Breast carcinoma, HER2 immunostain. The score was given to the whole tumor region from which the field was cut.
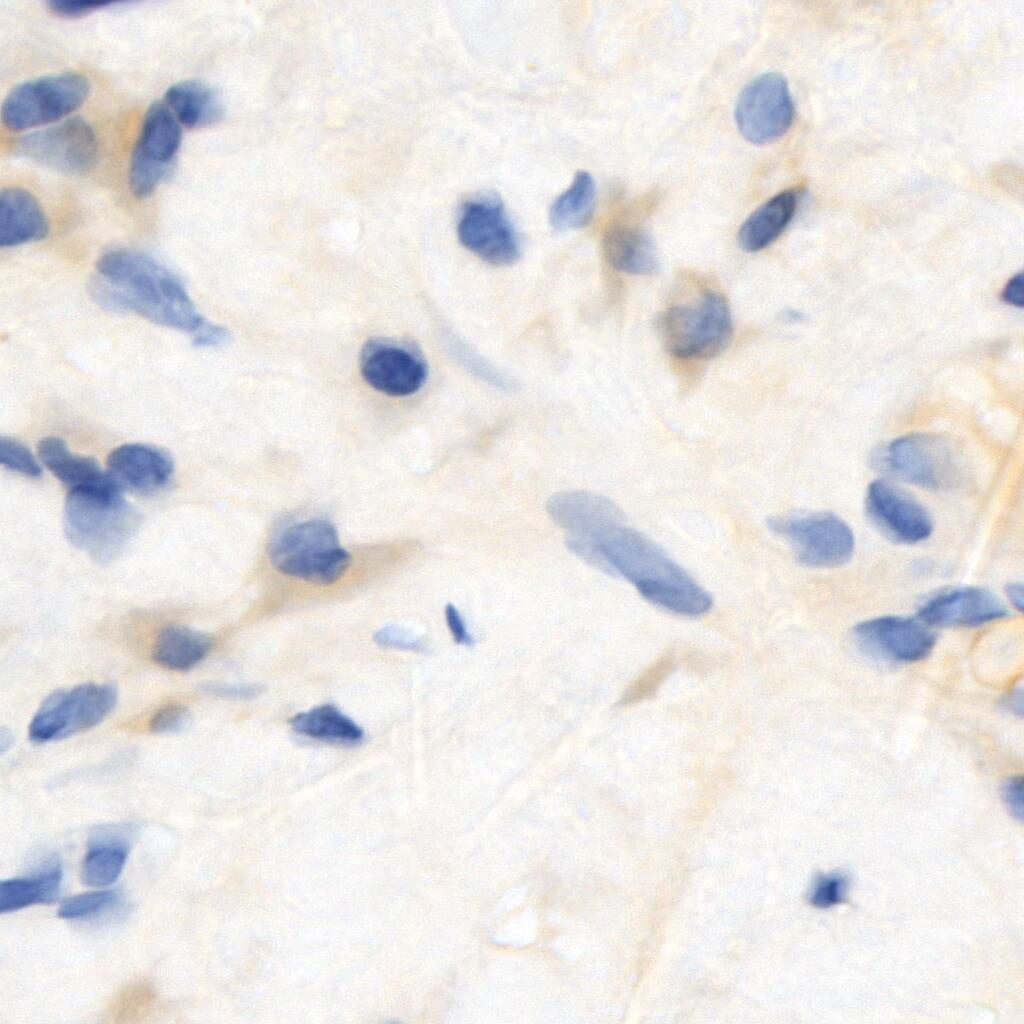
IHC score of the tumor region: 0, negative.